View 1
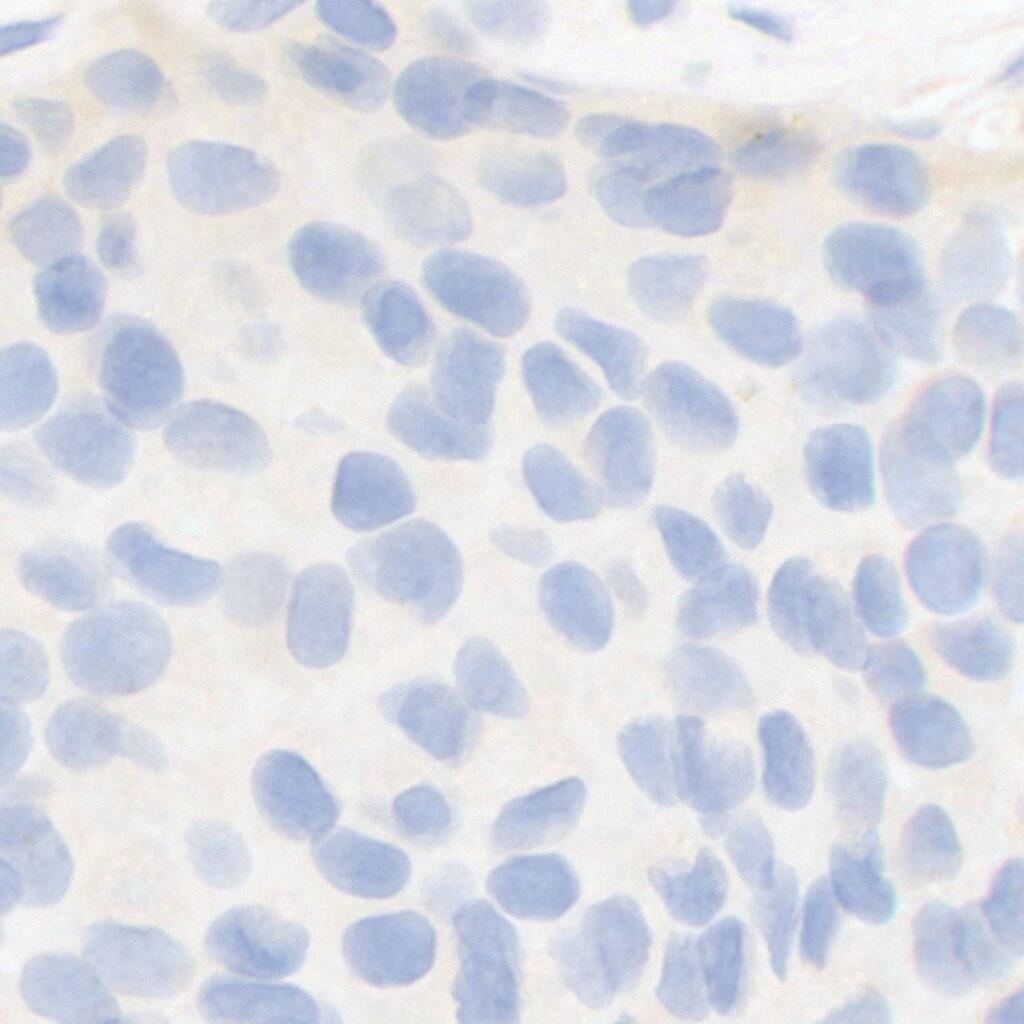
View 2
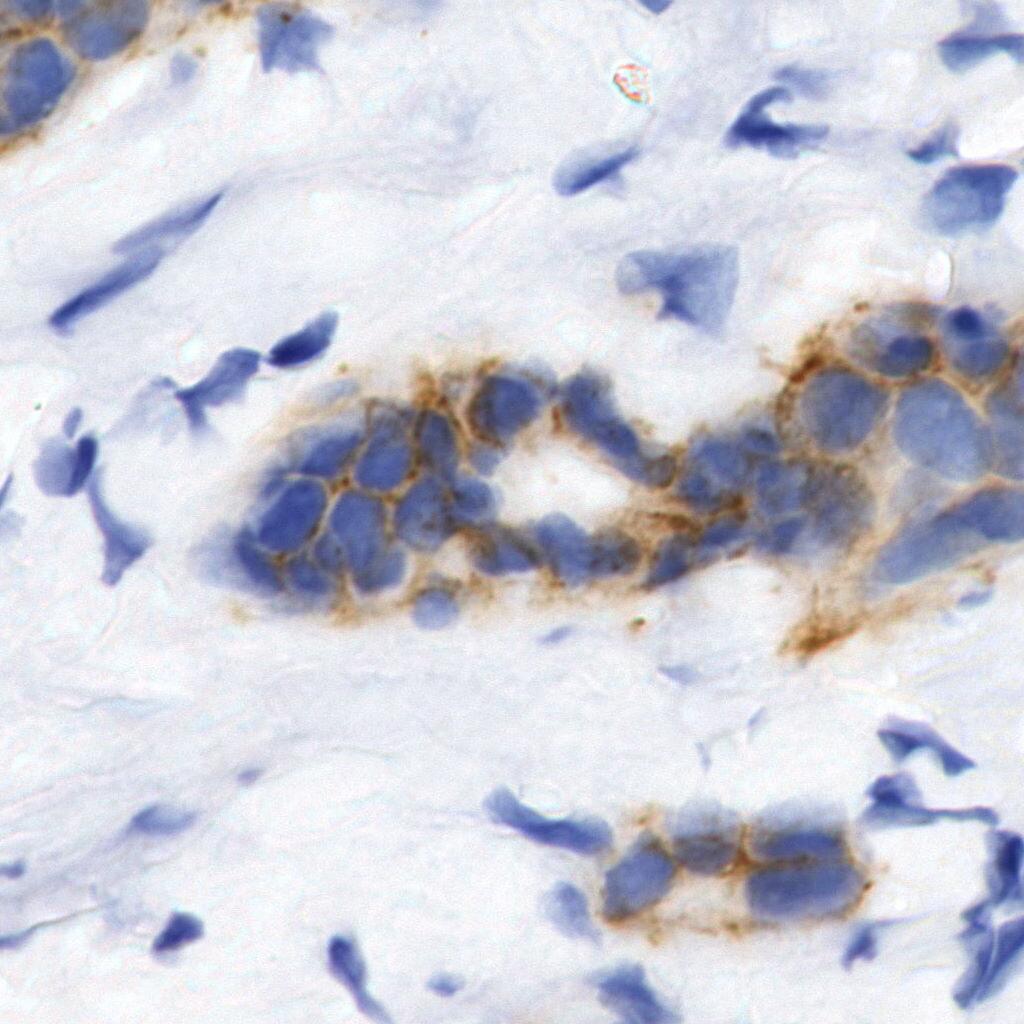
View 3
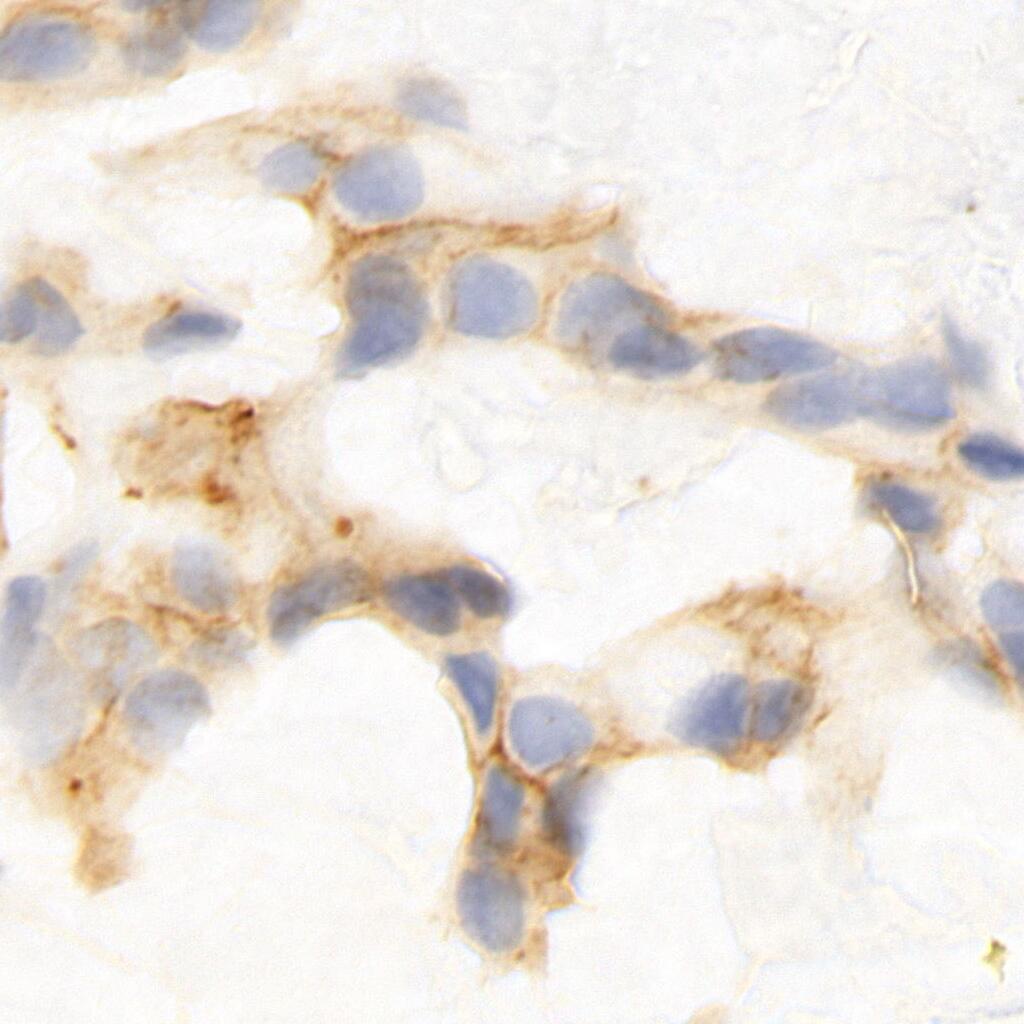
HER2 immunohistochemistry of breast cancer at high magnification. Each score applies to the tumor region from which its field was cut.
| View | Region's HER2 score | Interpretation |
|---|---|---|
| 1 | 0 | negative |
| 2 | 1+ | negative |
| 3 | 1+ | negative |